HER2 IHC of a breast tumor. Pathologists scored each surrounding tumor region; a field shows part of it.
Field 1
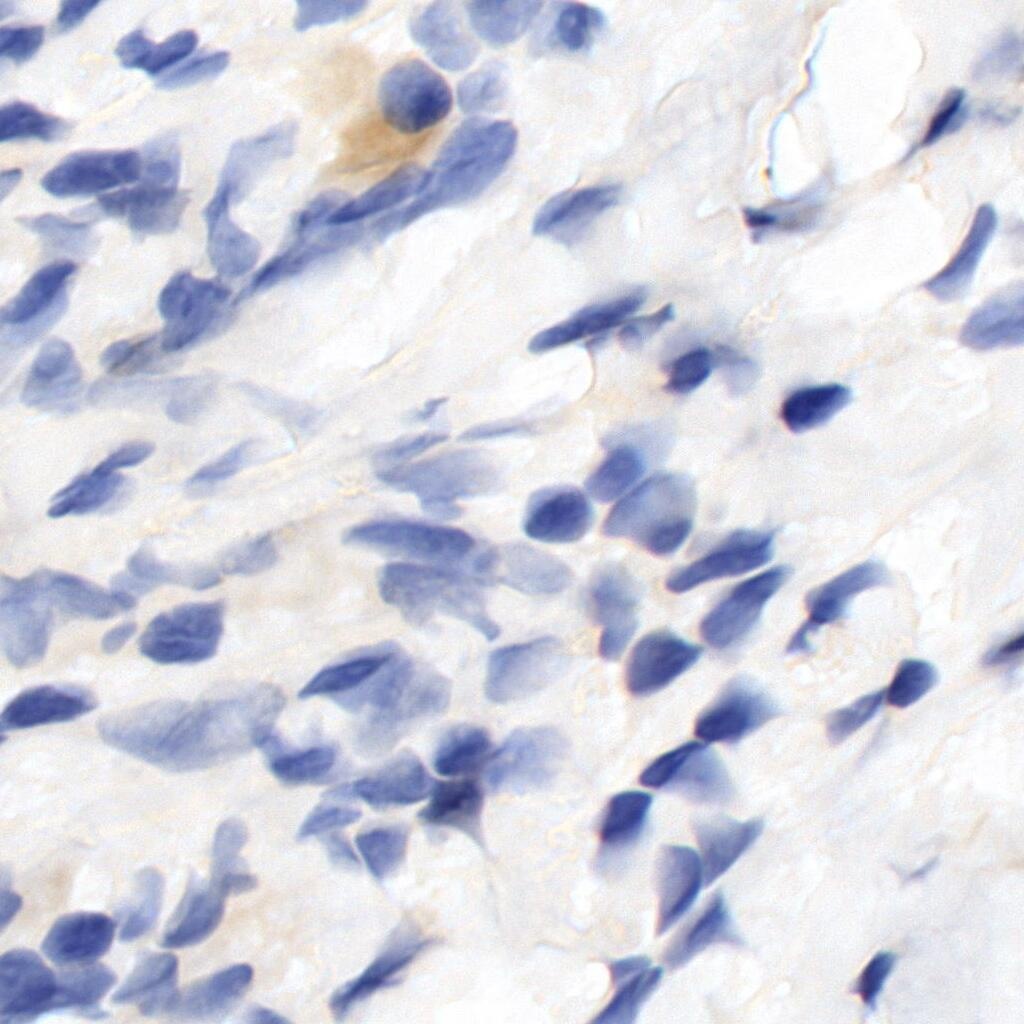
The region scores 0, which is negative.
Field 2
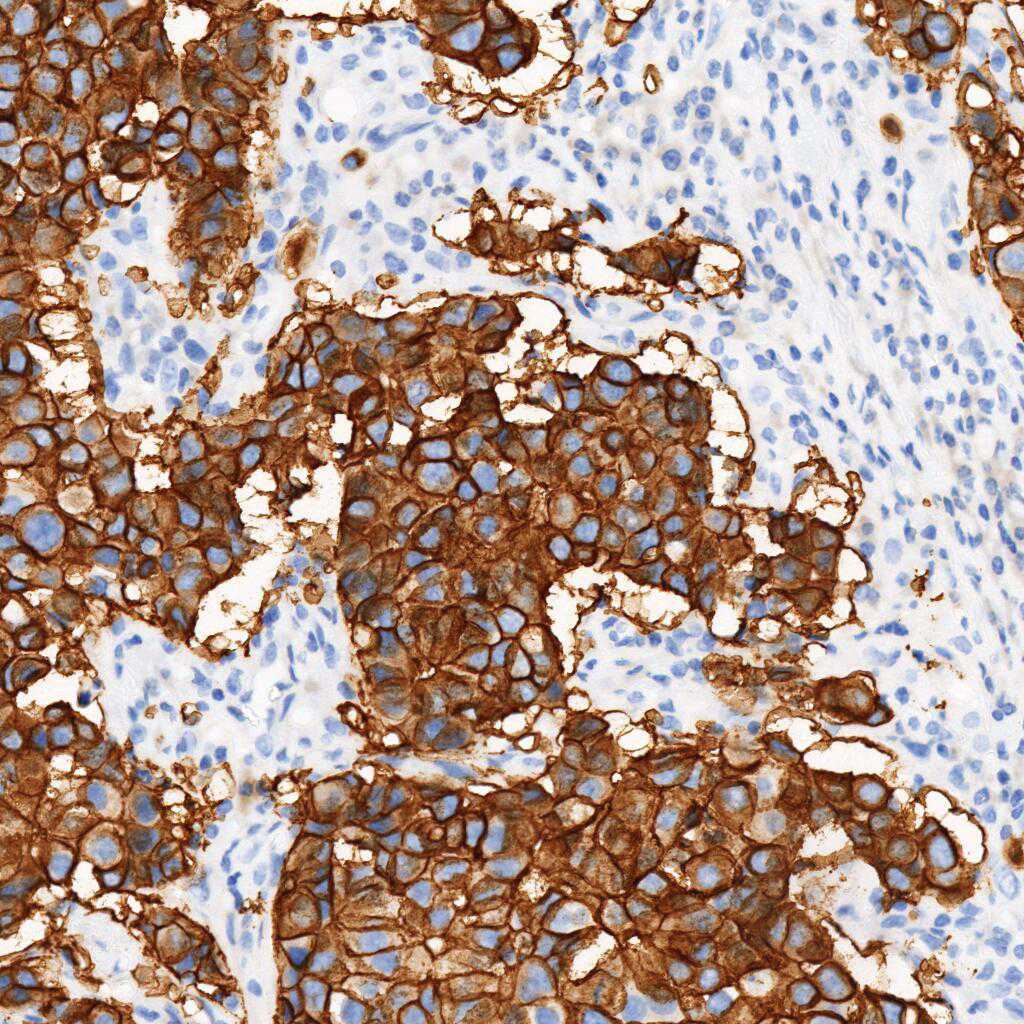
The region scores 3+, which is positive.
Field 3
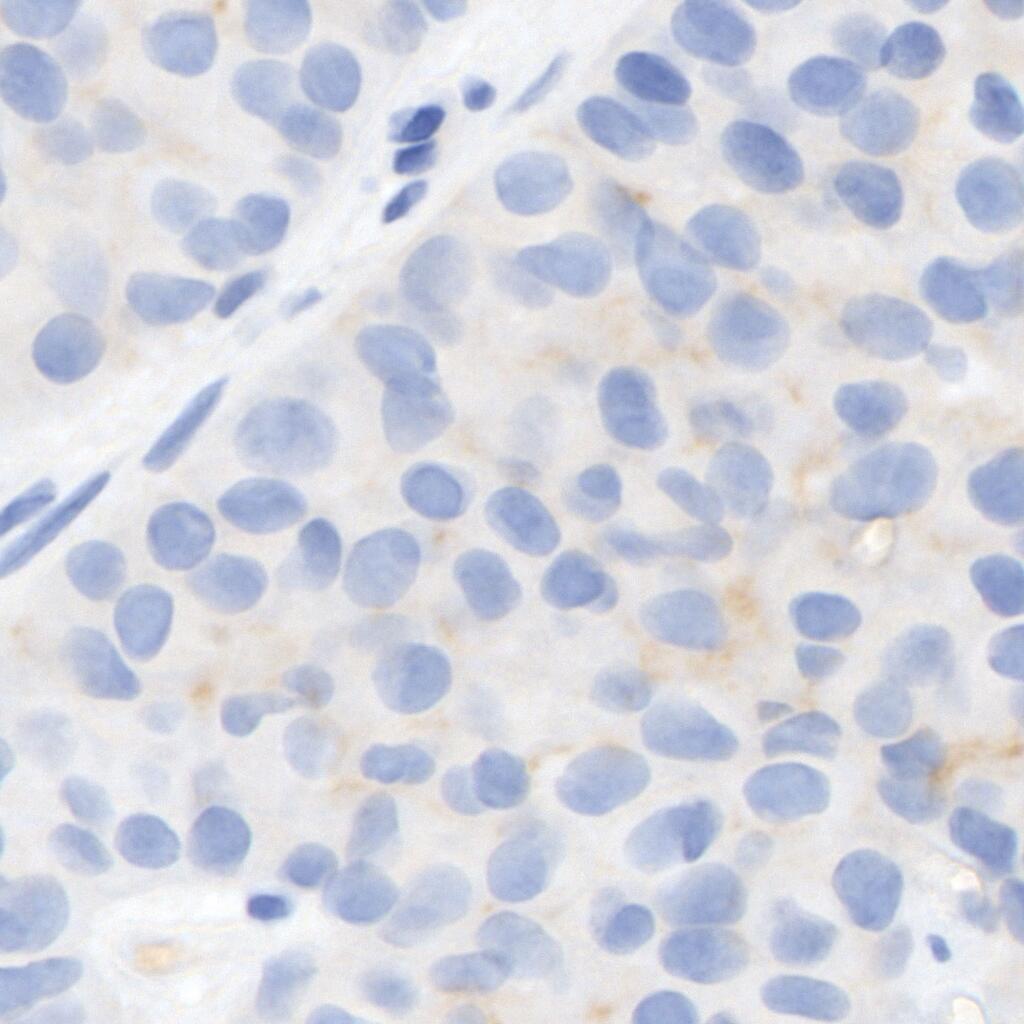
IHC score of the tumor region: 0 (negative).